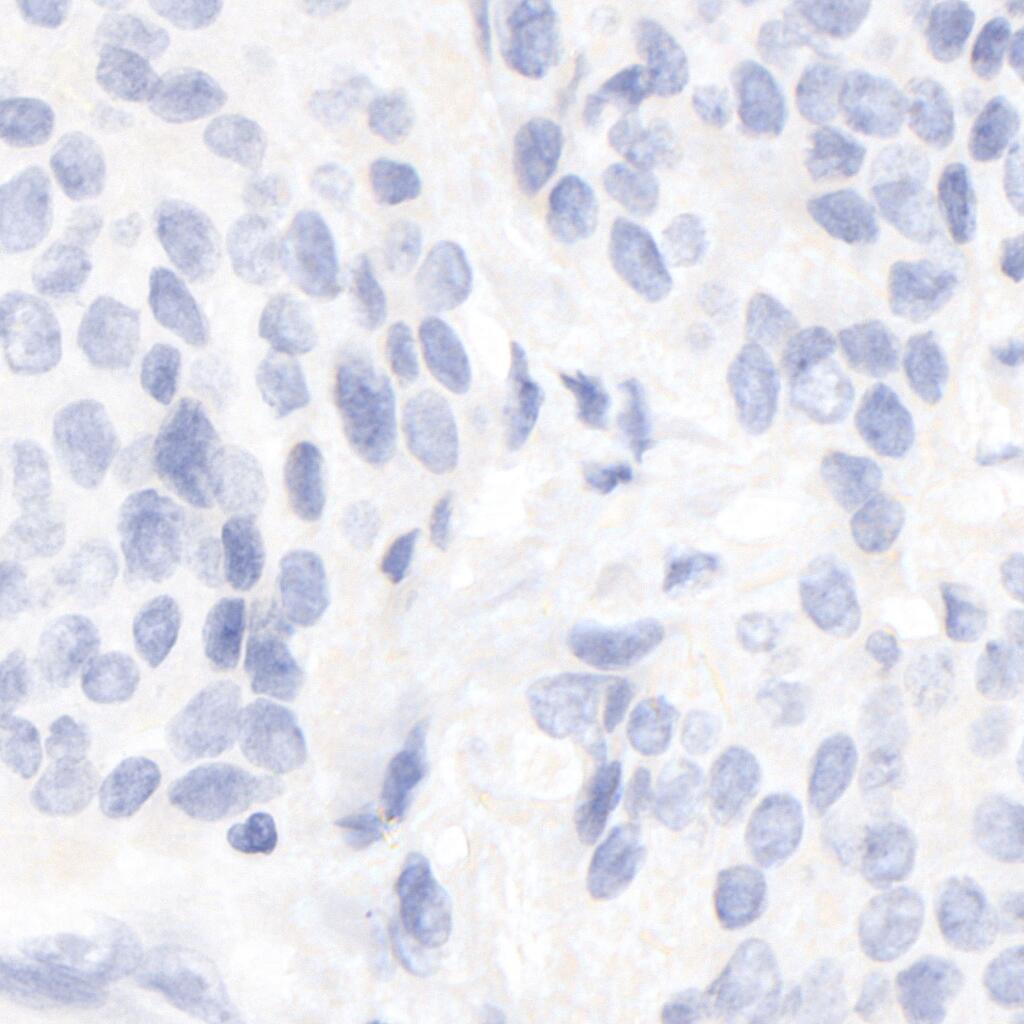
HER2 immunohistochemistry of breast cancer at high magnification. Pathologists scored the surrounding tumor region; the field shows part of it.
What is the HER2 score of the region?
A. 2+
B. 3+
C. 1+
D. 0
D. 0